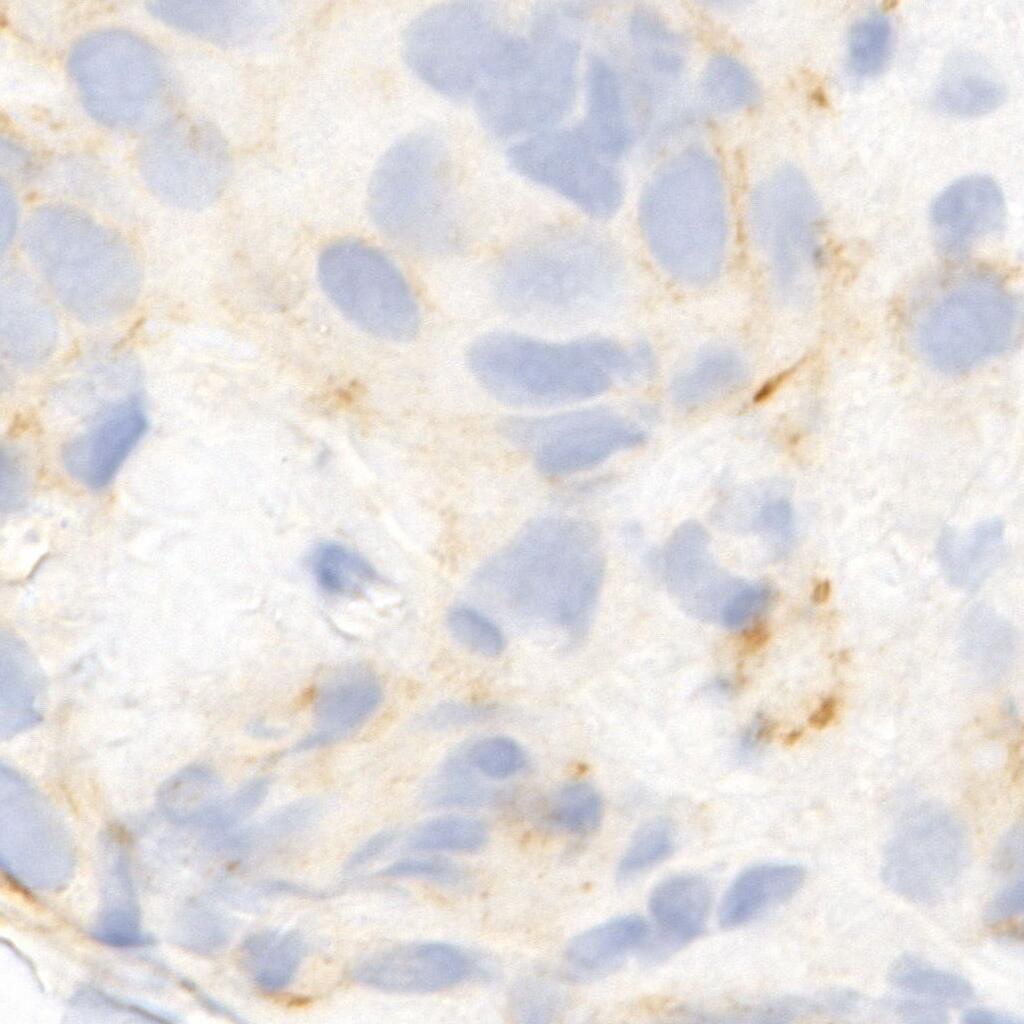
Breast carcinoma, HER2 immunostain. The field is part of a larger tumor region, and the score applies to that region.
{"region_her2_score": "1+", "interpretation": "negative"}